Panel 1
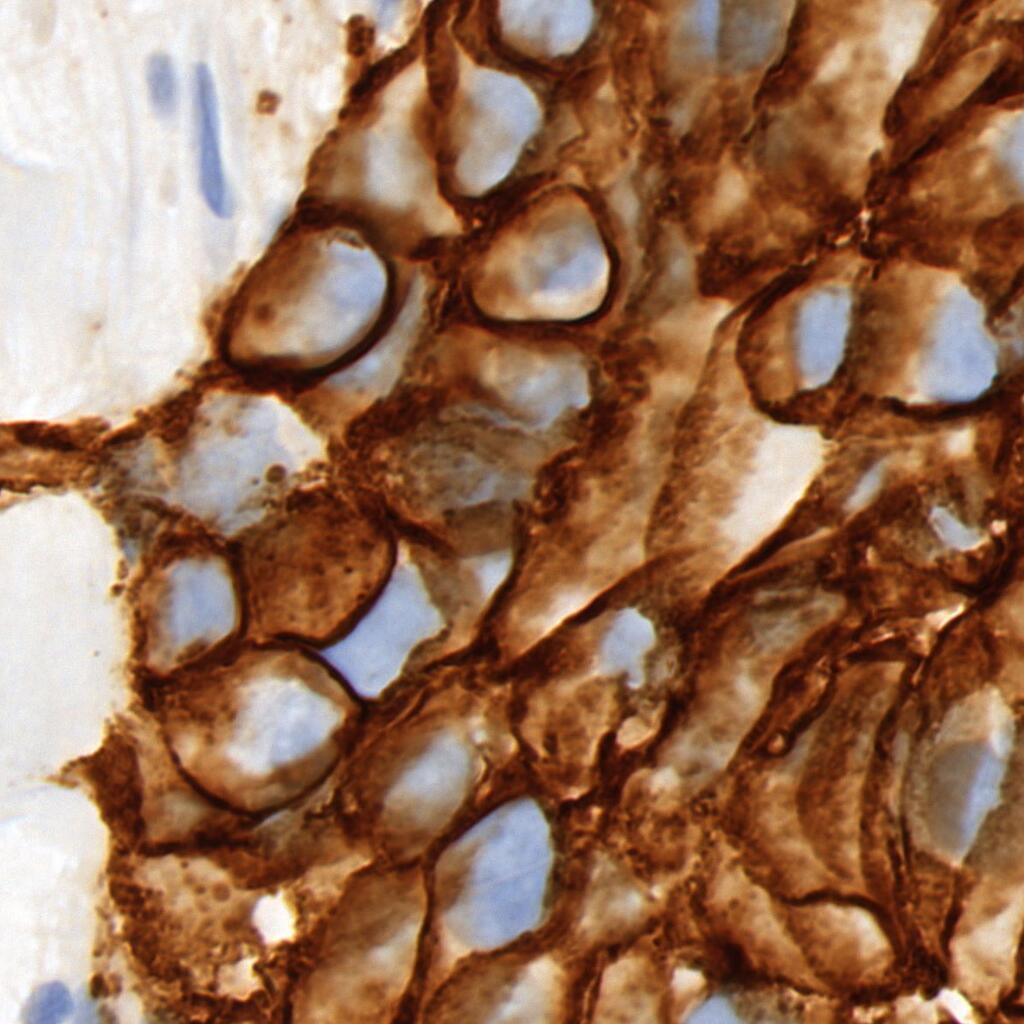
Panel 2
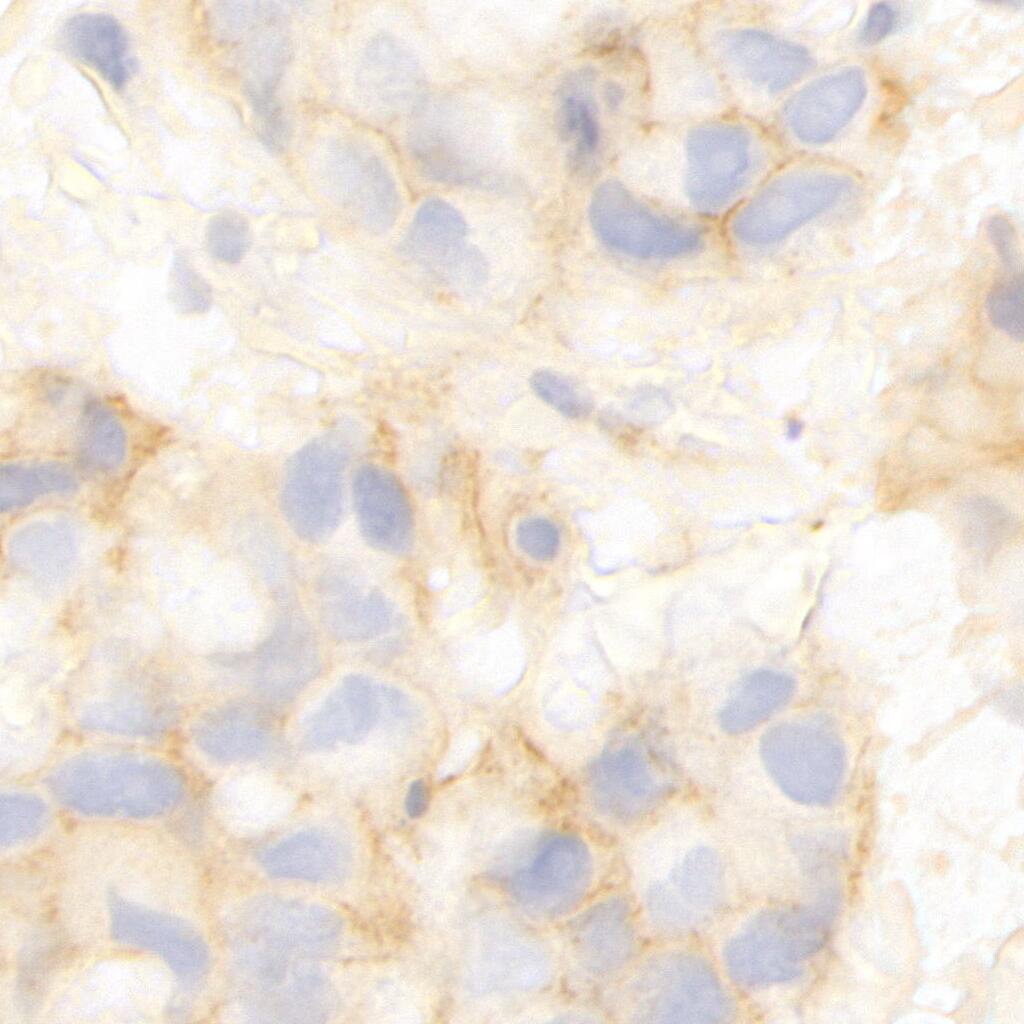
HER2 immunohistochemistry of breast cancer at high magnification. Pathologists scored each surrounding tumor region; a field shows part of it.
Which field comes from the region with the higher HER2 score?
The region of Panel 1 (3+) scores higher than the region of Panel 2 (1+).
Panel 1: positive.
Panel 2: negative.